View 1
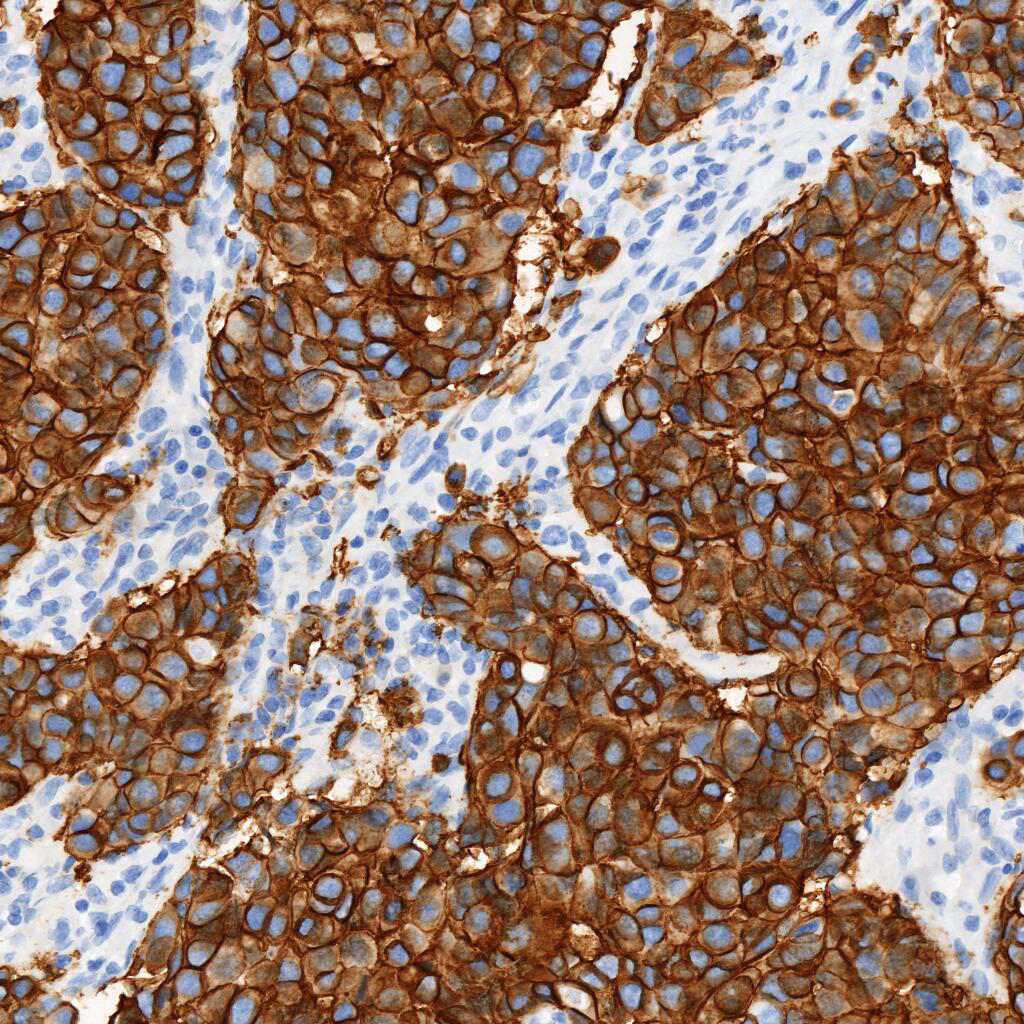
Breast cancer tissue stained for HER2.
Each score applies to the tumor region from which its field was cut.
{"region_her2_score": "3+", "interpretation": "positive"}
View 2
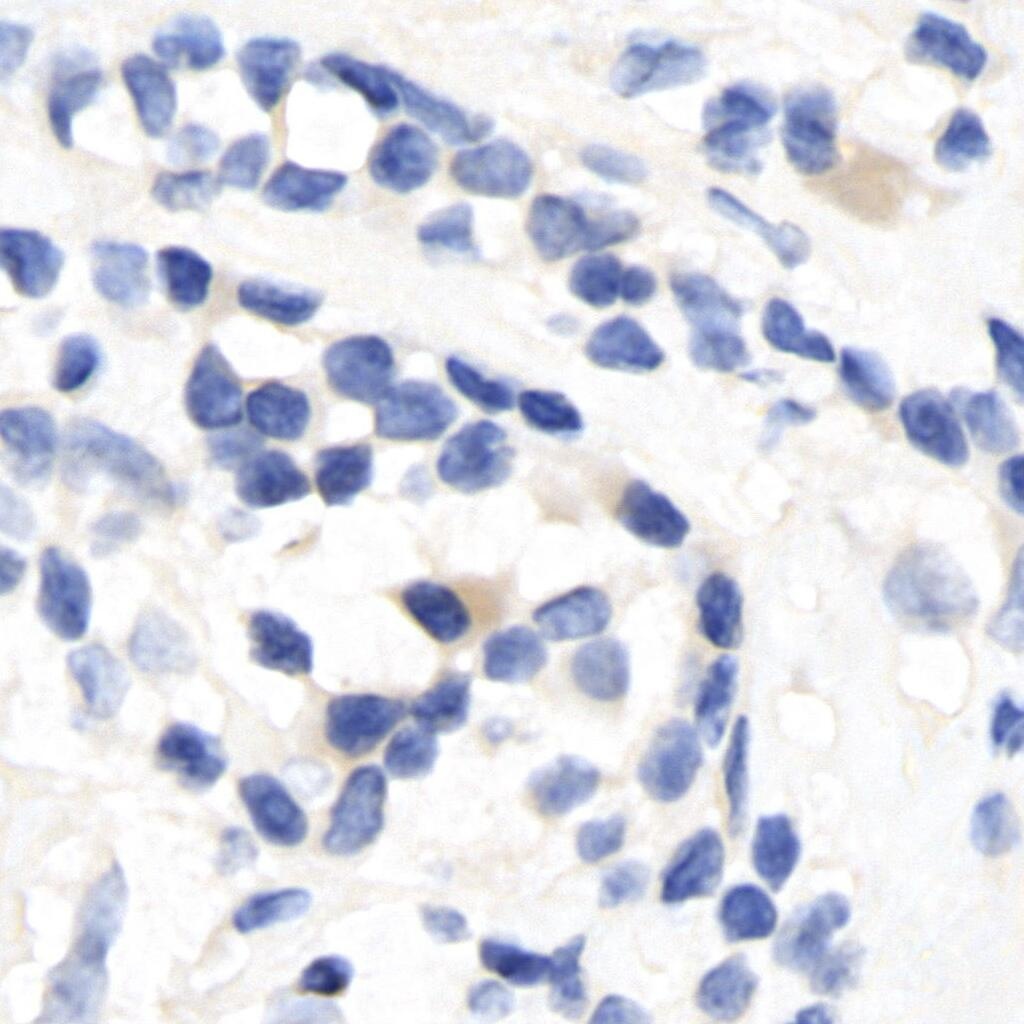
{"region_her2_ihc_score": "0", "interpretation": "negative"}
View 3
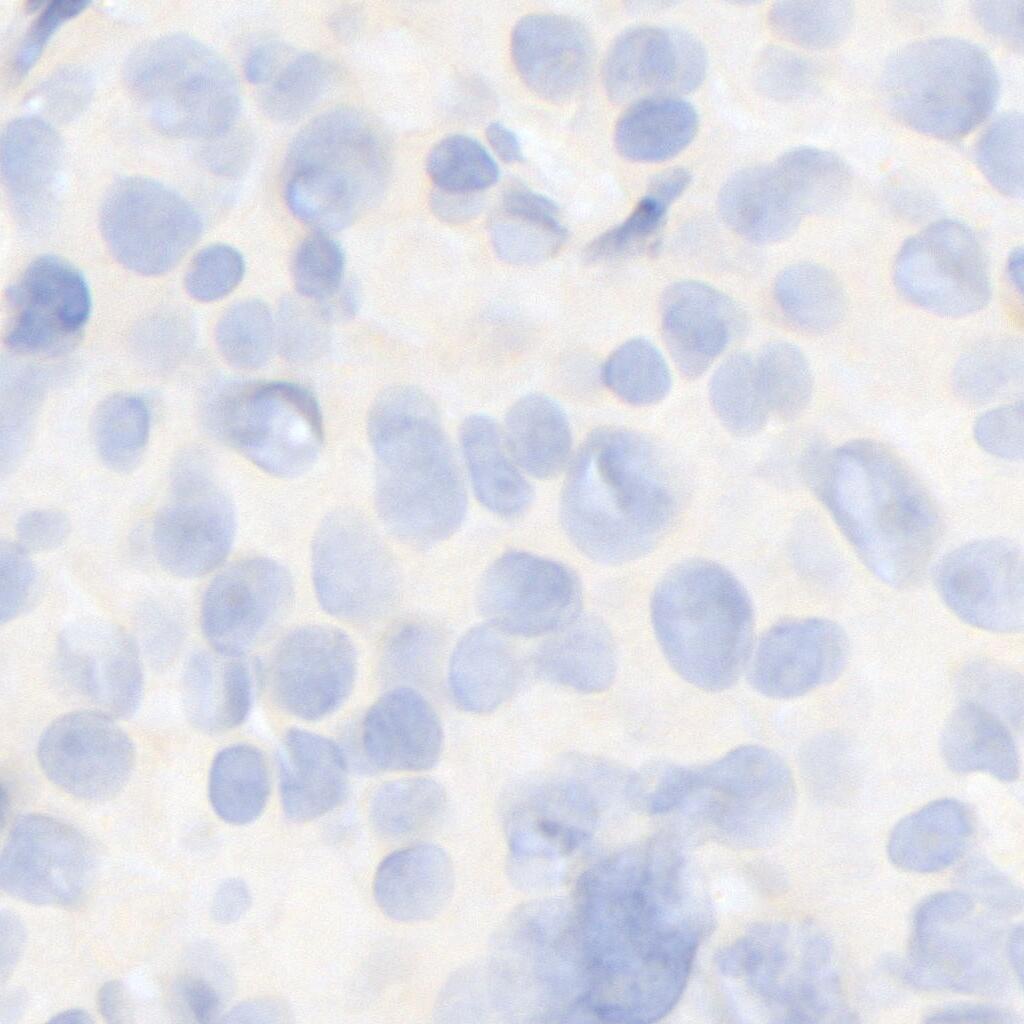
{"region_her2_score": "0", "interpretation": "negative"}